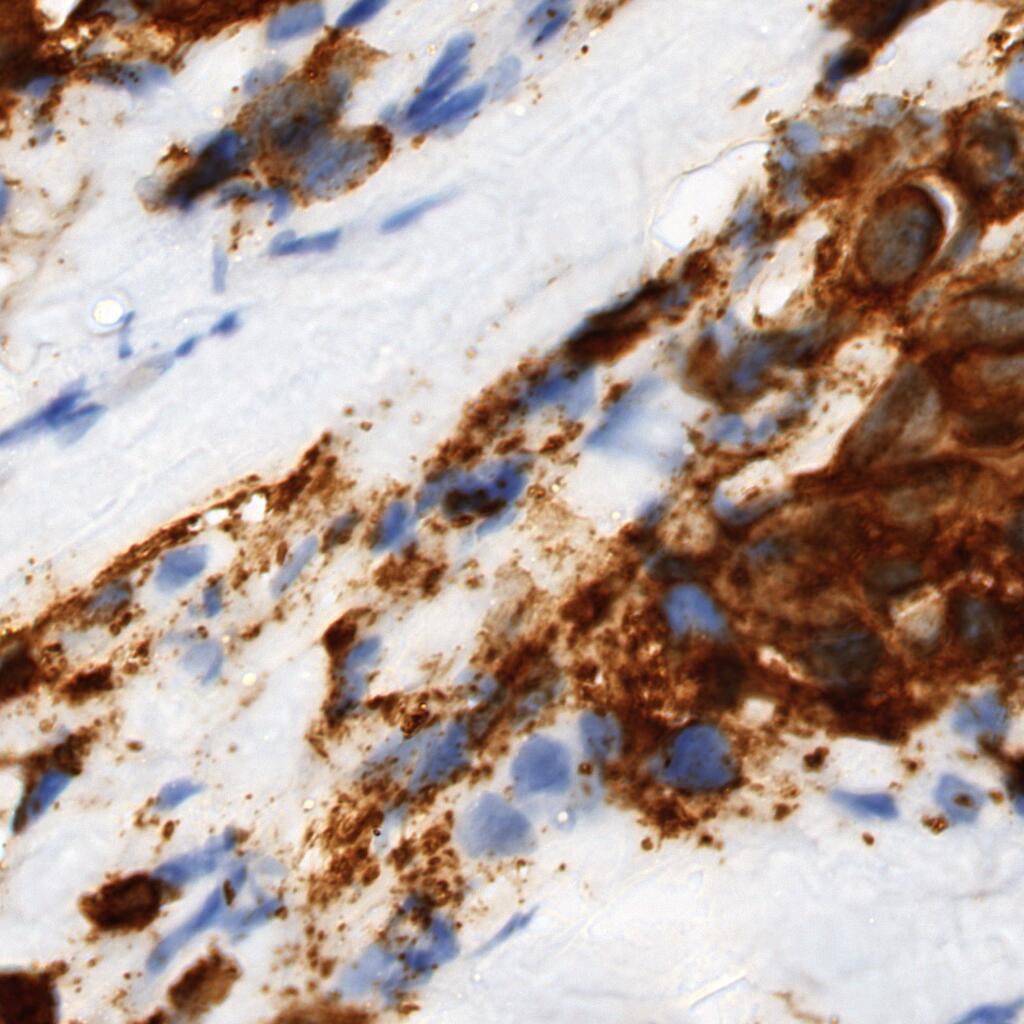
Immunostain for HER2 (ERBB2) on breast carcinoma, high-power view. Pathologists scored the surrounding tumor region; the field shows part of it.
{"region_her2_score": "3+", "interpretation": "positive"}